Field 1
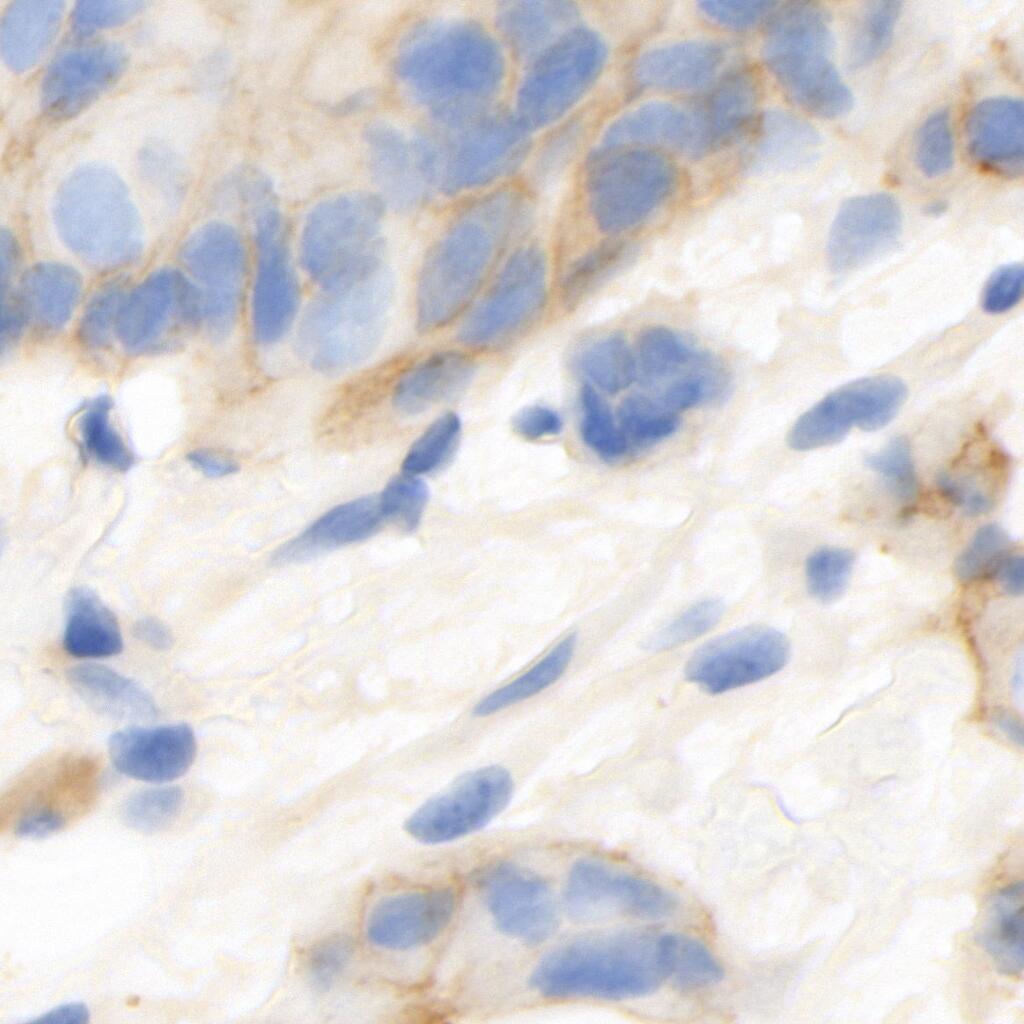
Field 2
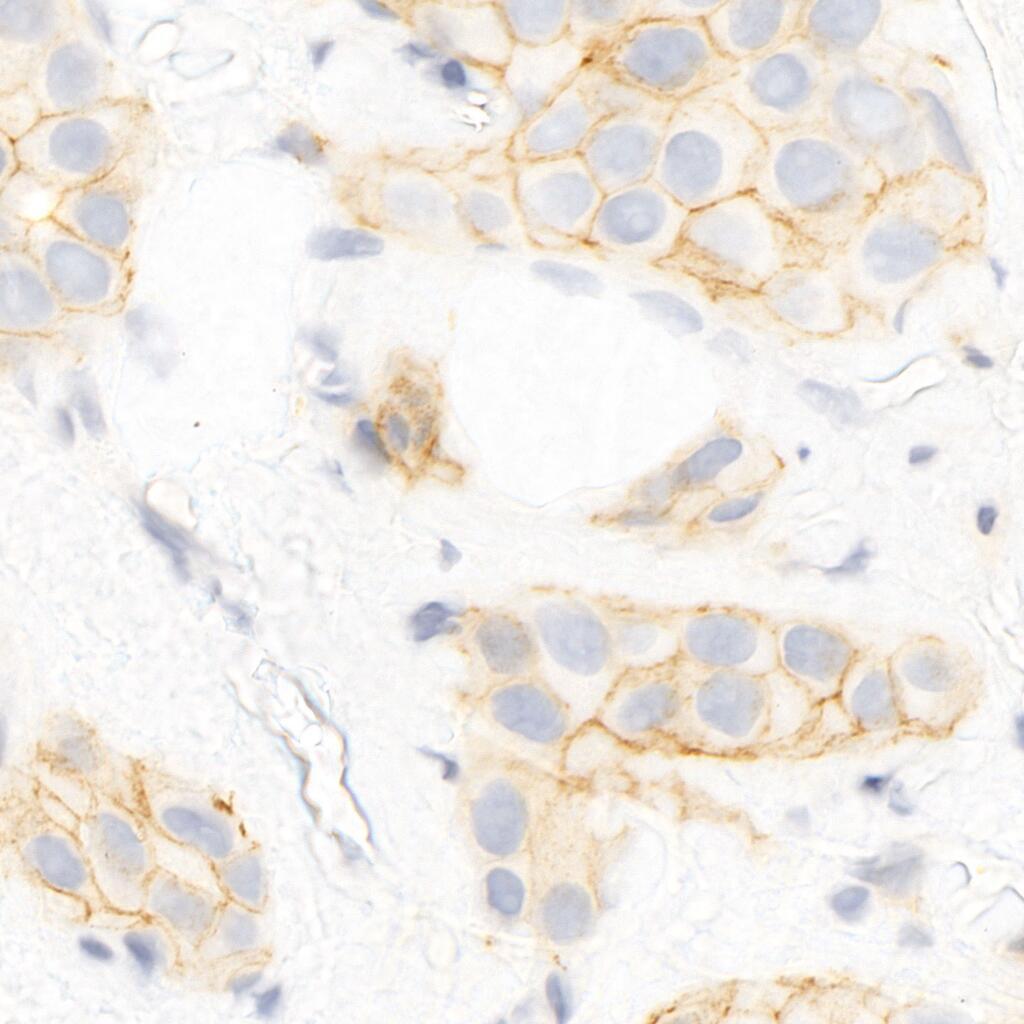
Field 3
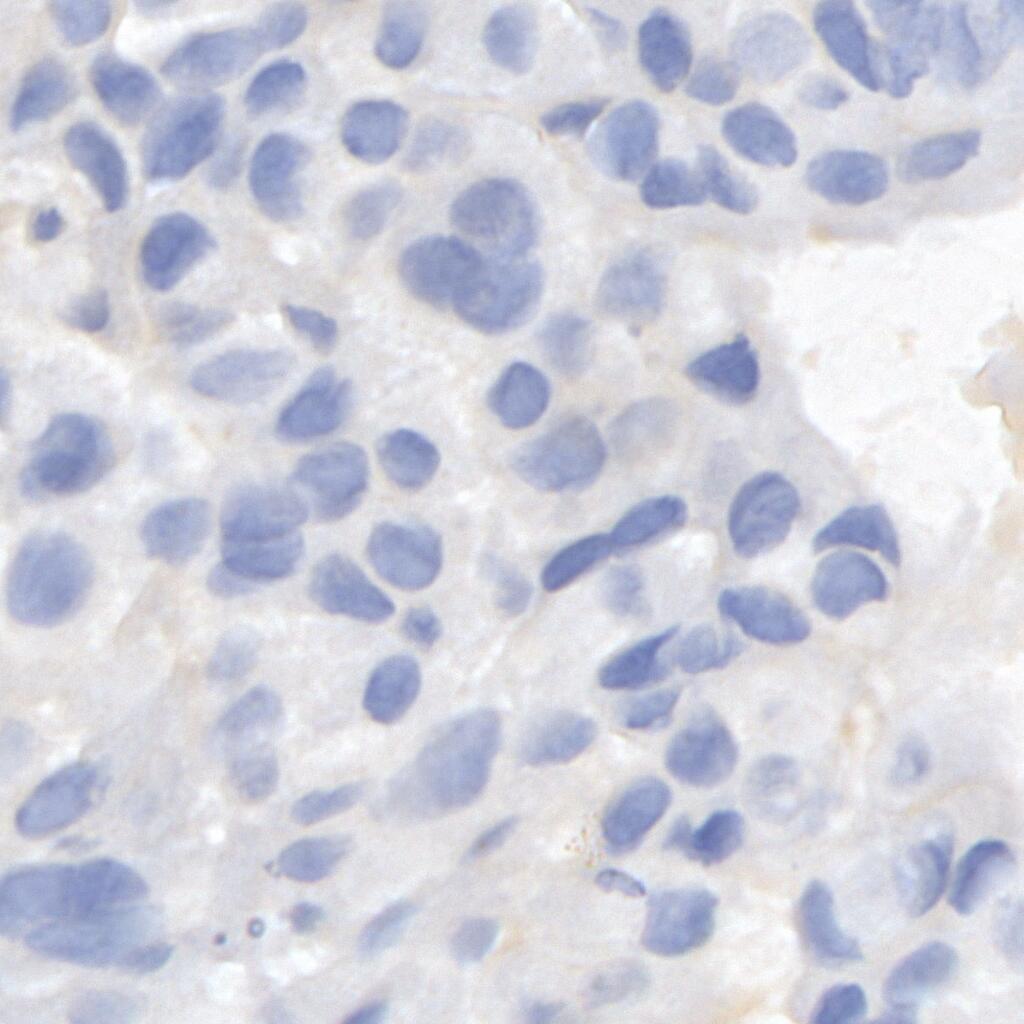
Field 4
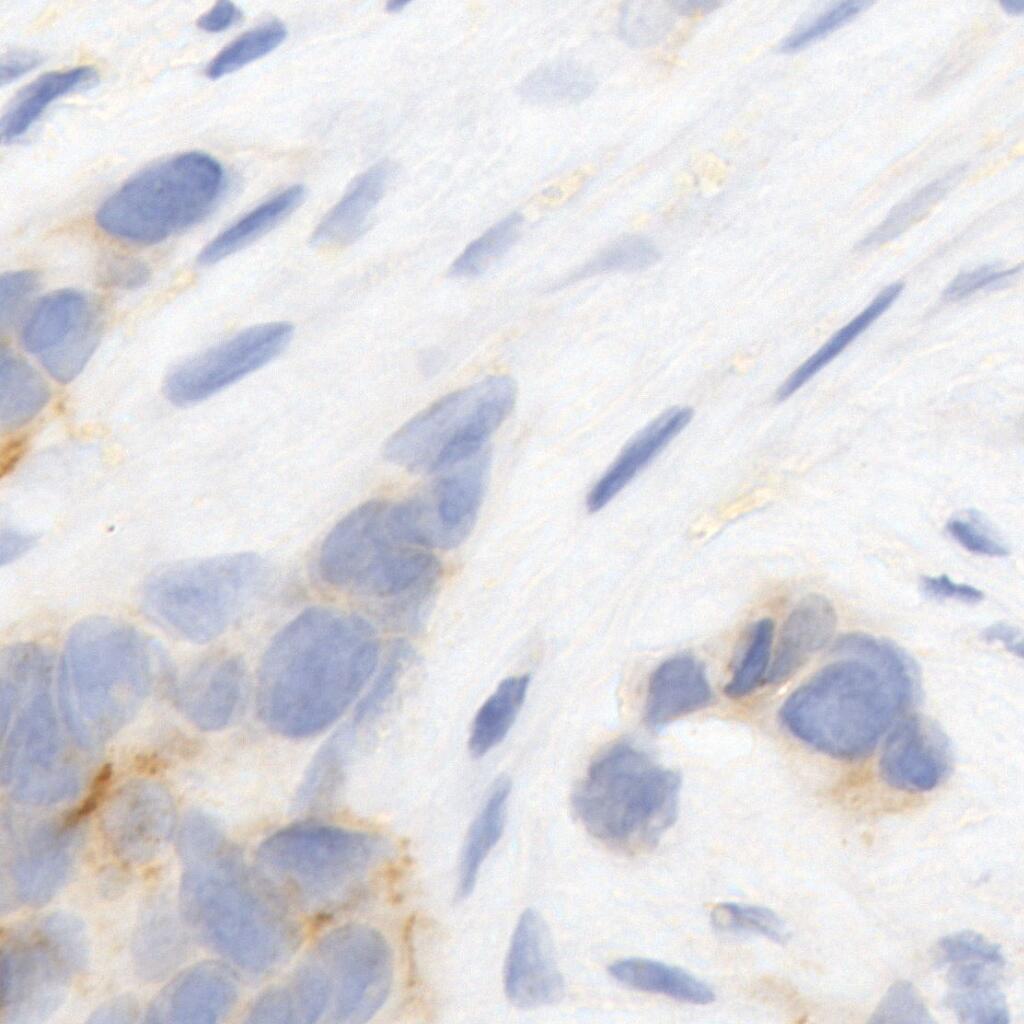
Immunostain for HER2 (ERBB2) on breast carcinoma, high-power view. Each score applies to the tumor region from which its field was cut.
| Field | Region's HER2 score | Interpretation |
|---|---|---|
| 1 | 1+ | negative |
| 2 | 1+ | negative |
| 3 | 0 | negative |
| 4 | 1+ | negative |